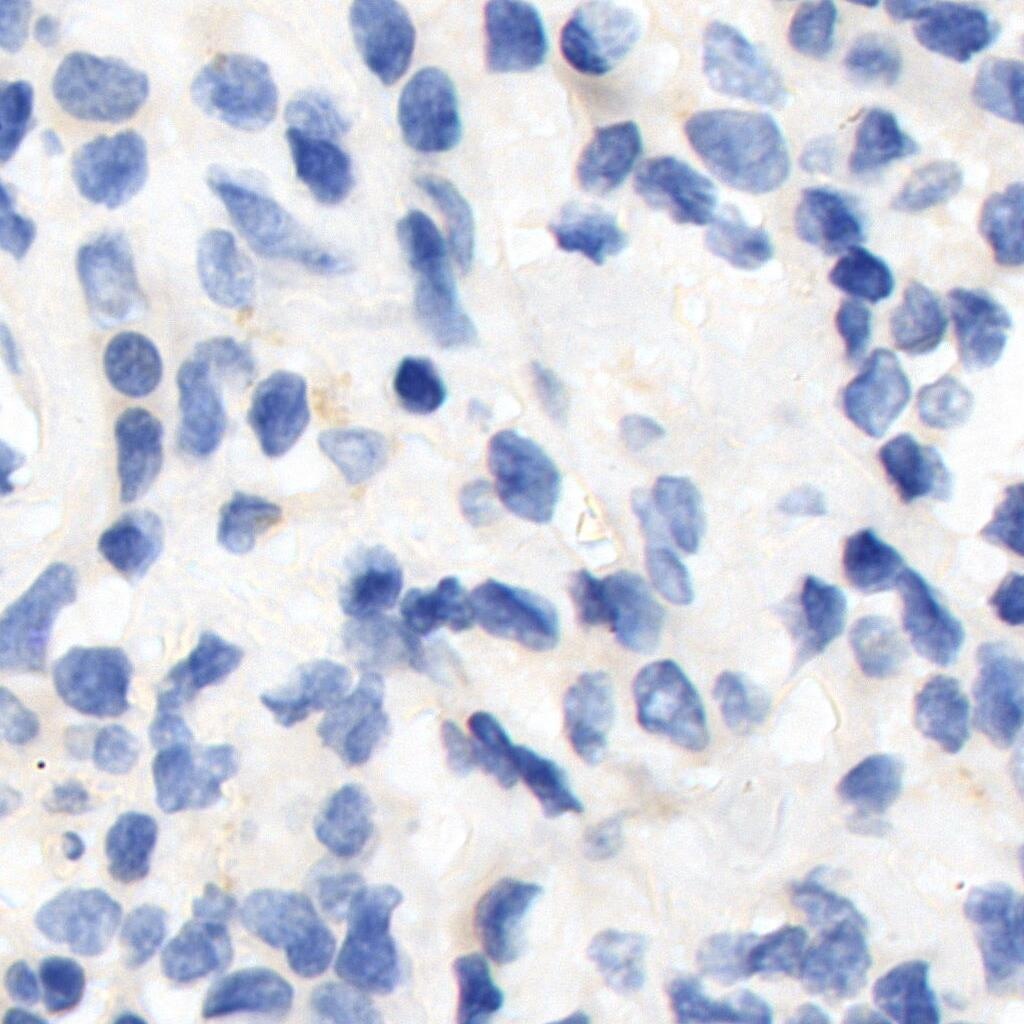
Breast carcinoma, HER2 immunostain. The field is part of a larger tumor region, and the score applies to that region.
IHC score of the tumor region: 0
Interpretation: negative